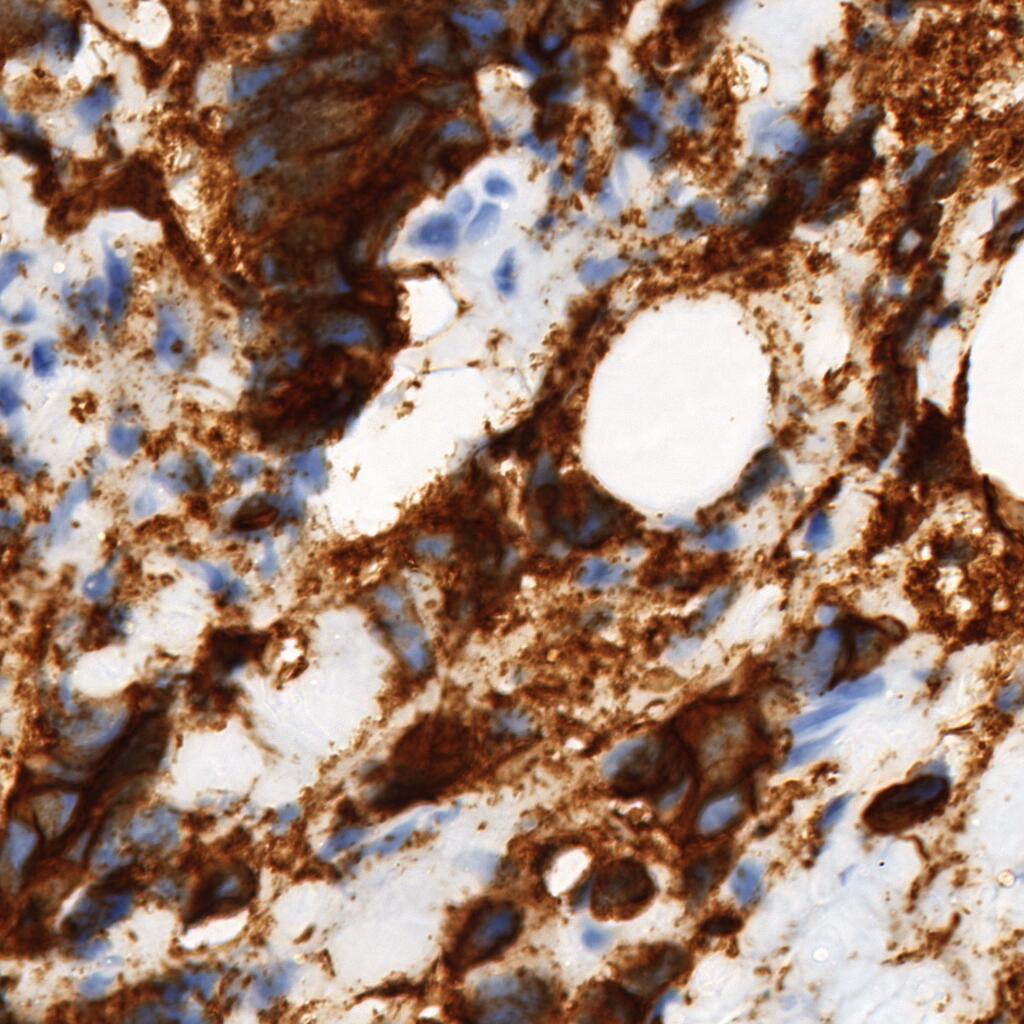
Immunostain for HER2 (ERBB2) on breast carcinoma, high-power view.
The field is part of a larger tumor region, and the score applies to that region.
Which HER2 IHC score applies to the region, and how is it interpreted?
Region's HER2 IHC score: 3+ (positive).